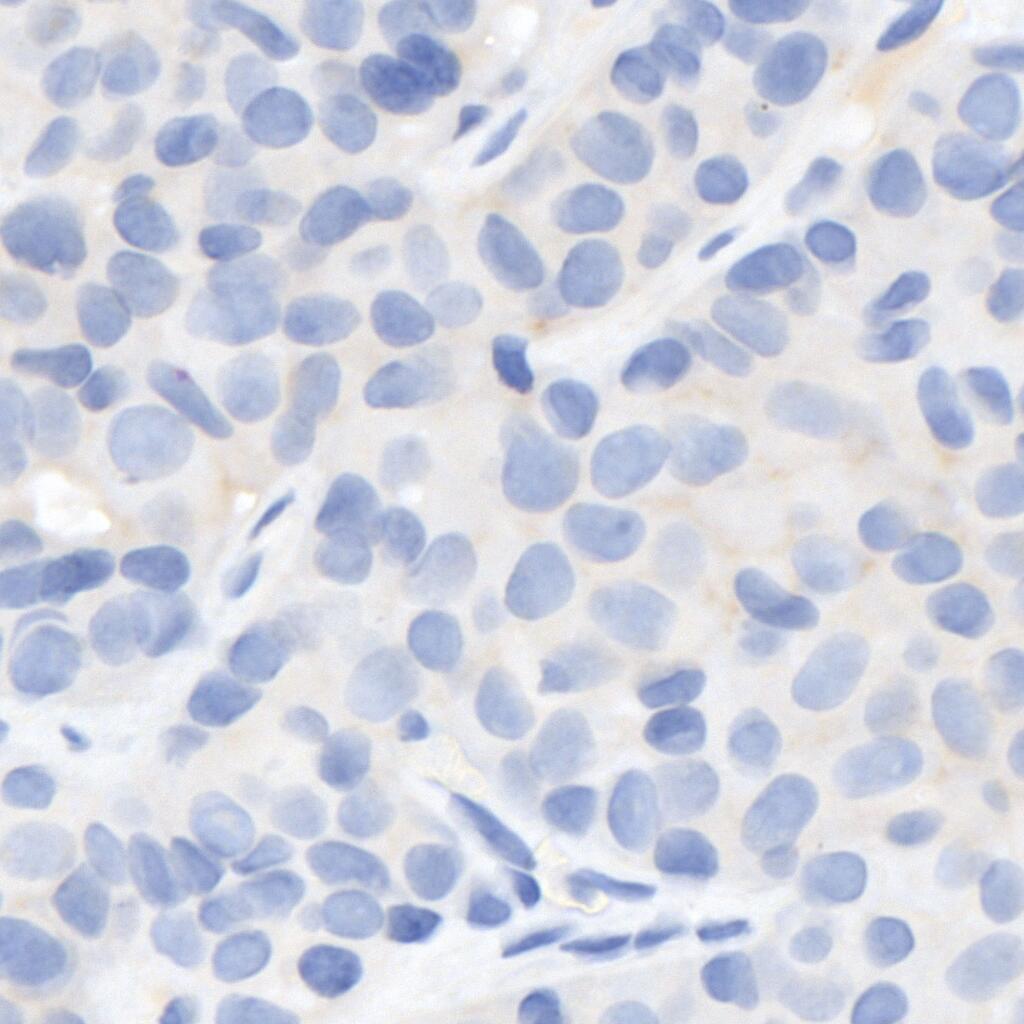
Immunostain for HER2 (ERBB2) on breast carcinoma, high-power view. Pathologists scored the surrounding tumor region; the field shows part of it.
IHC score of the tumor region: 0, negative.